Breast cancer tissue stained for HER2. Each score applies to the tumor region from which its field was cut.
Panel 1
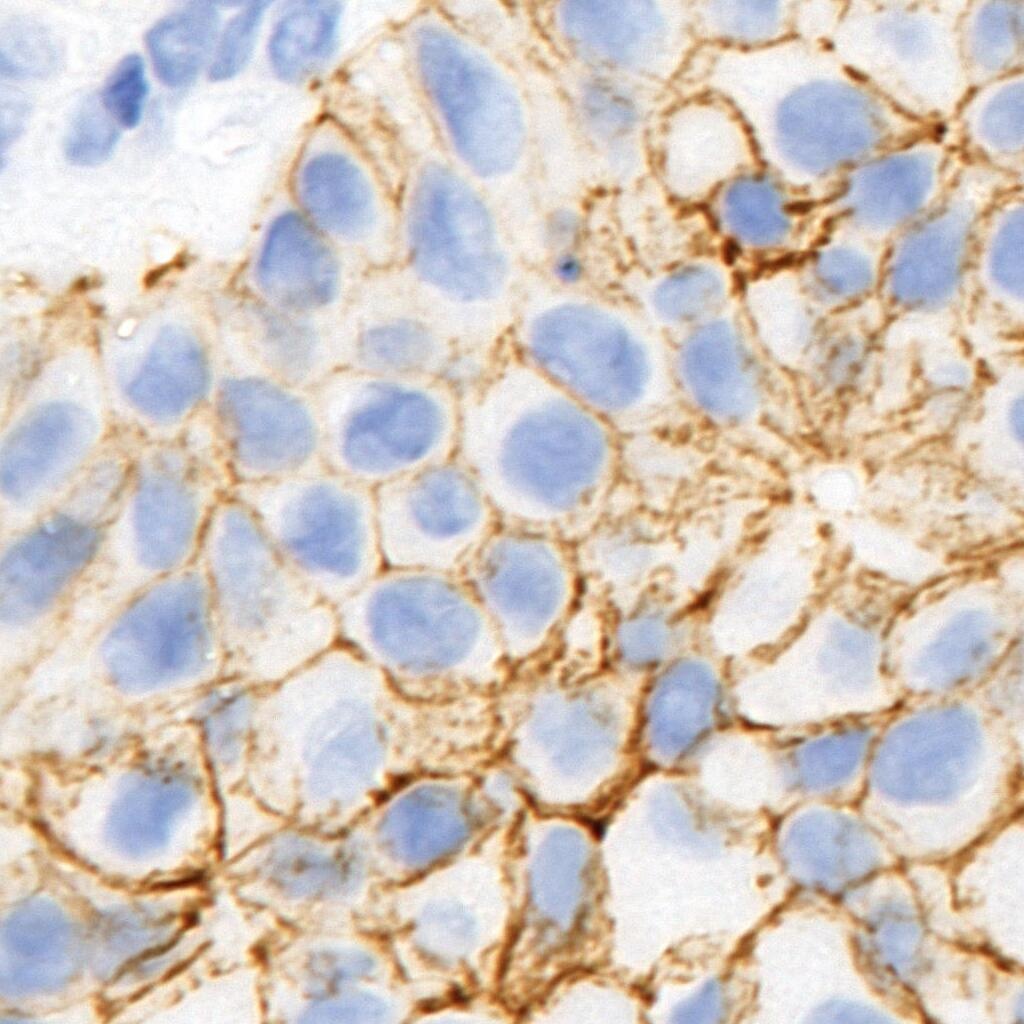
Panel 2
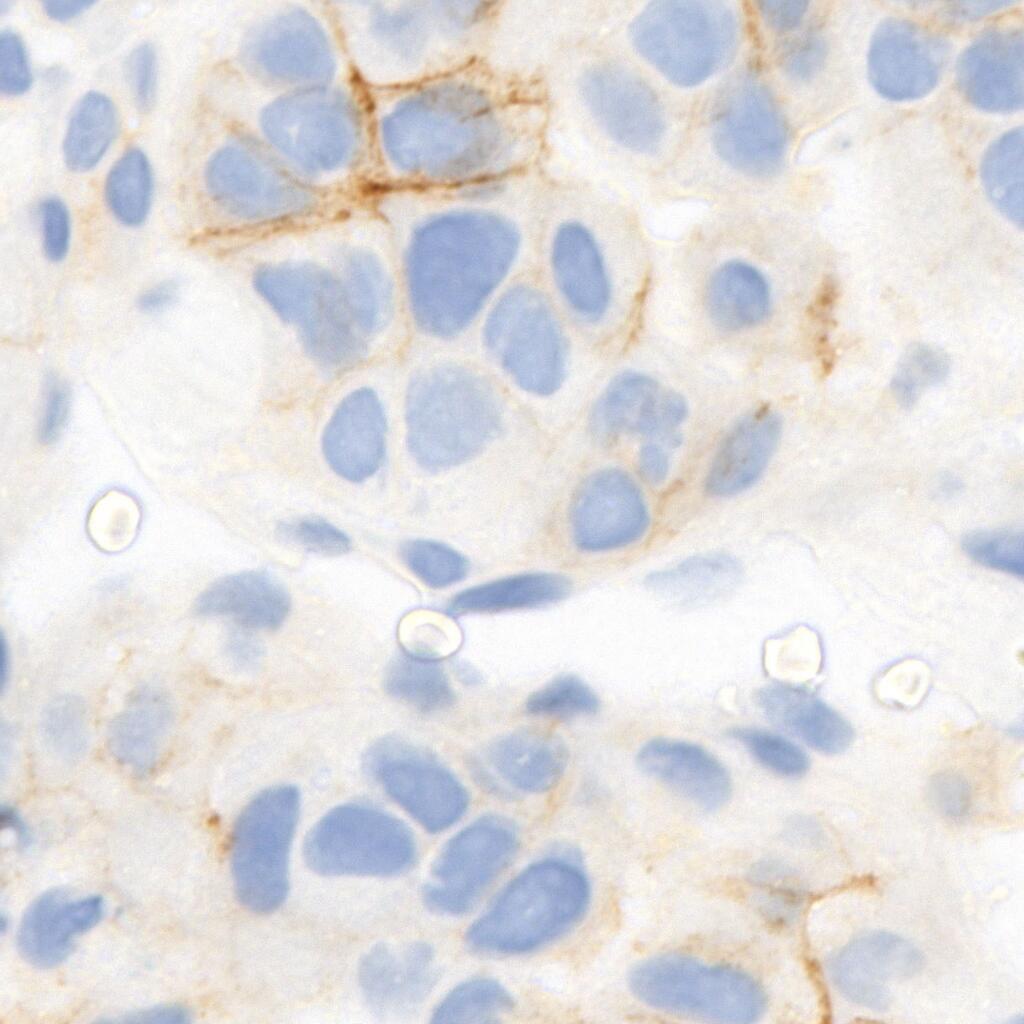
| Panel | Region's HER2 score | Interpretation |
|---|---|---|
| 1 | 2+ | equivocal |
| 2 | 1+ | negative |